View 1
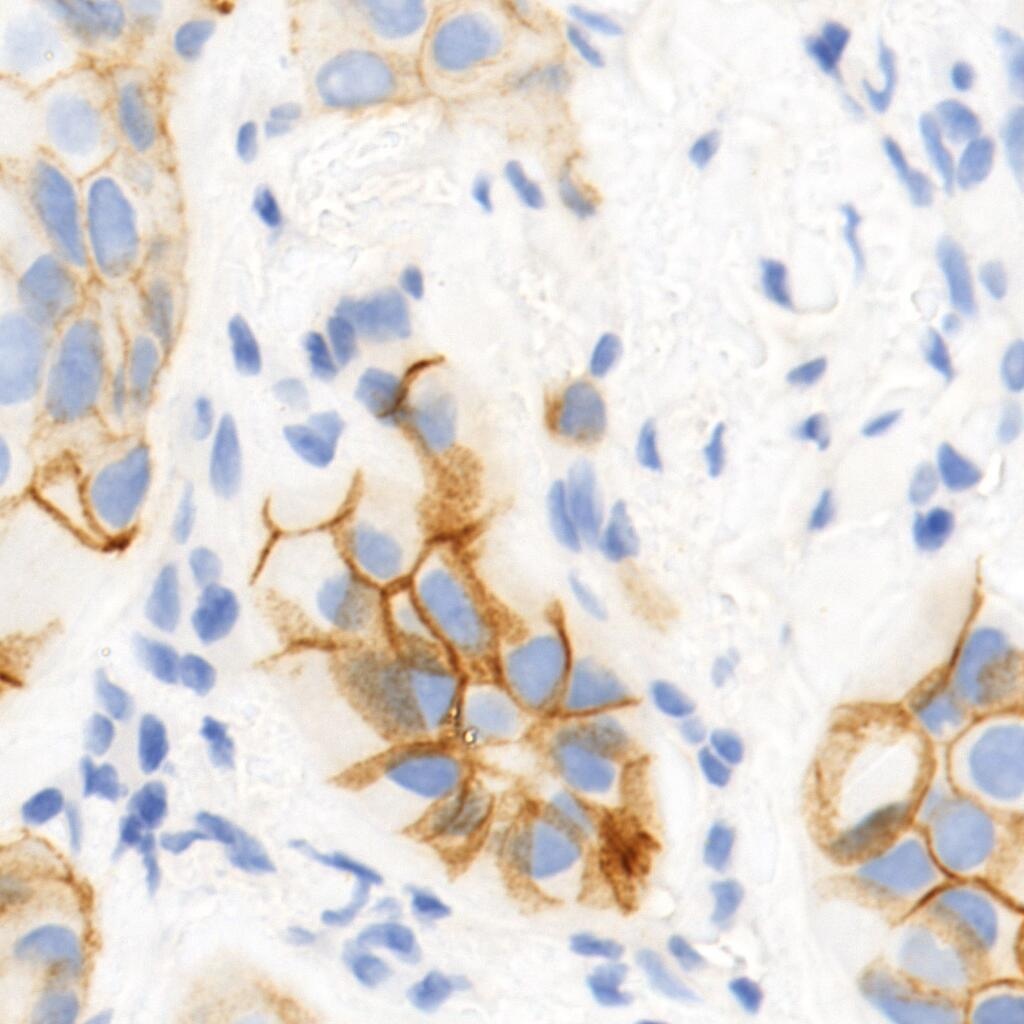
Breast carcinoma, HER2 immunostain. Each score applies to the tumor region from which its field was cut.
{"region_her2_ihc_score": "2+", "interpretation": "equivocal"}
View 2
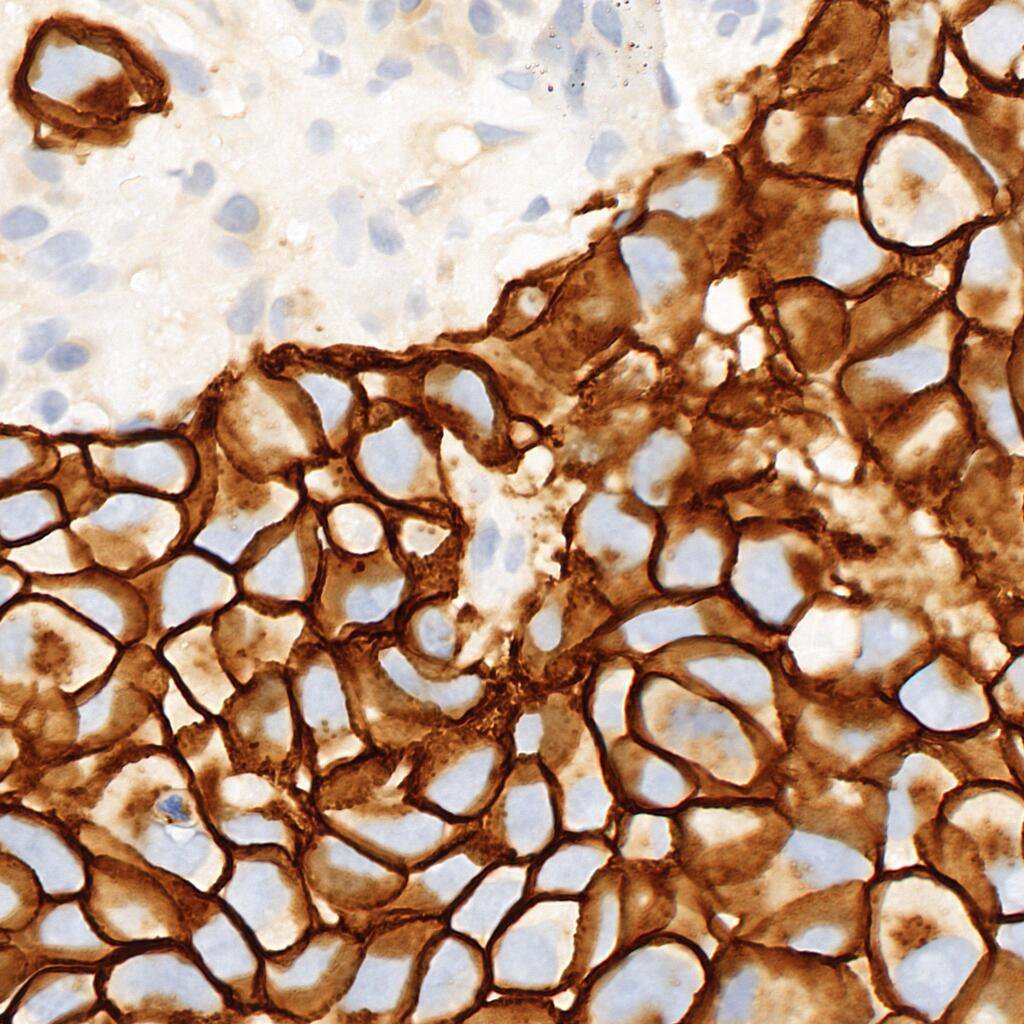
{"region_her2_score": "3+", "interpretation": "positive"}
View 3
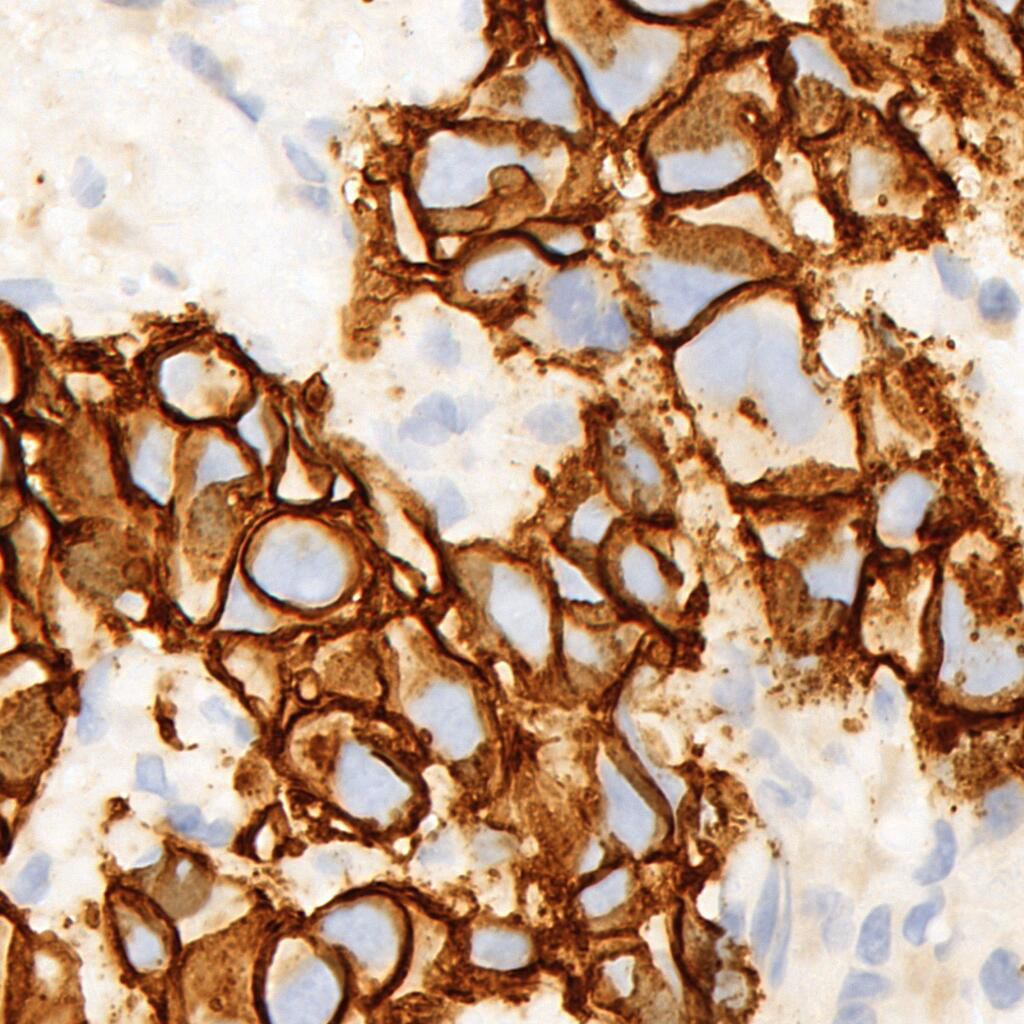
{"region_her2_ihc_score": "3+", "interpretation": "positive"}